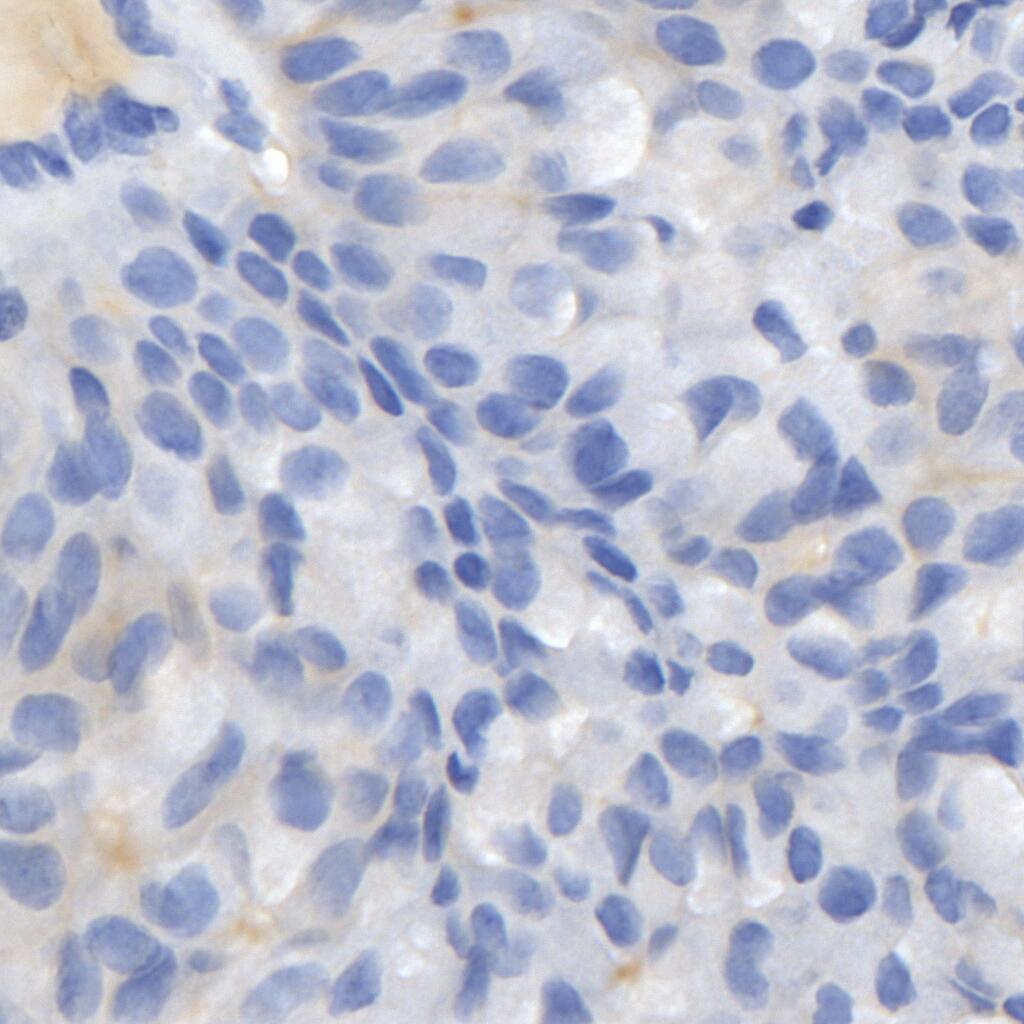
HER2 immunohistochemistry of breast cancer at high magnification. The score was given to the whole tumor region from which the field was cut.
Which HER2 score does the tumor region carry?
IHC score of the tumor region: 0 (negative).